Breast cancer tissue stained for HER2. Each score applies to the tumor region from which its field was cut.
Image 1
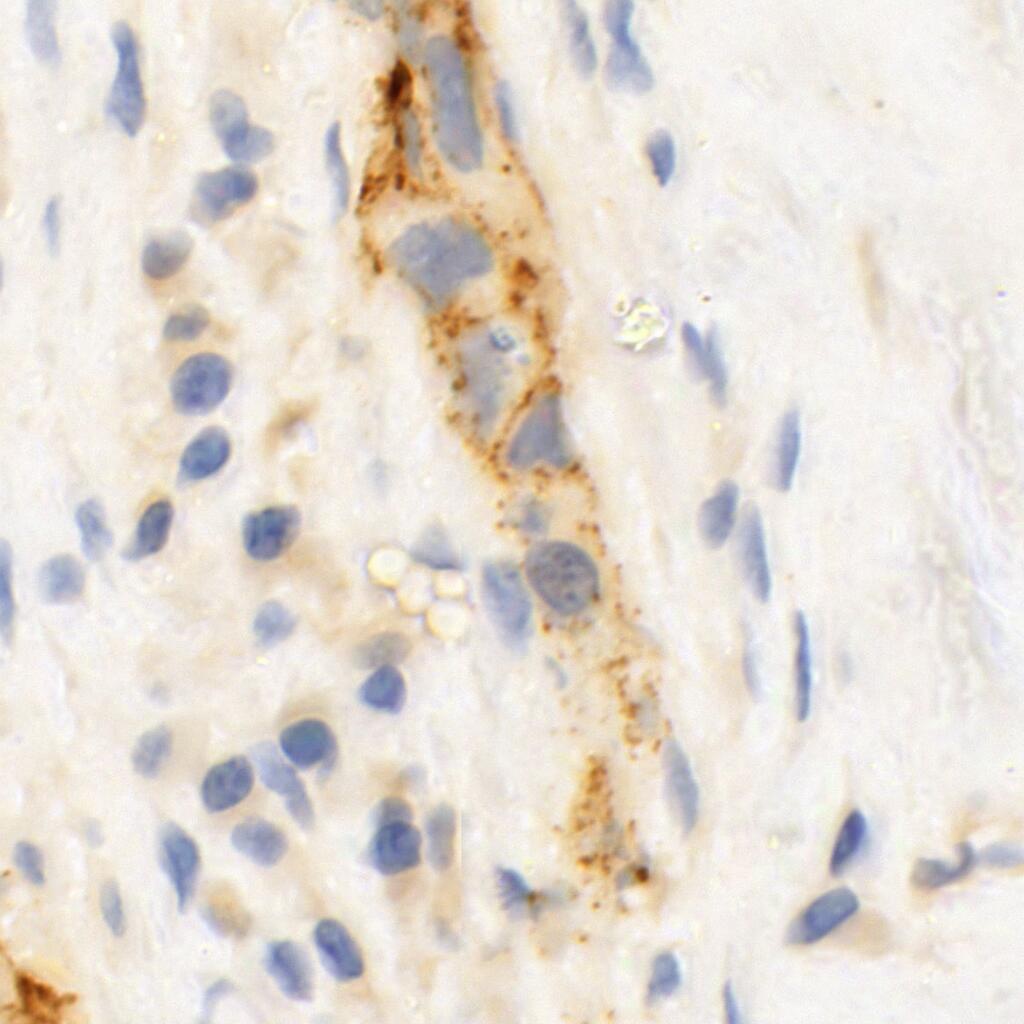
{"region_her2_ihc_score": "1+", "interpretation": "negative"}
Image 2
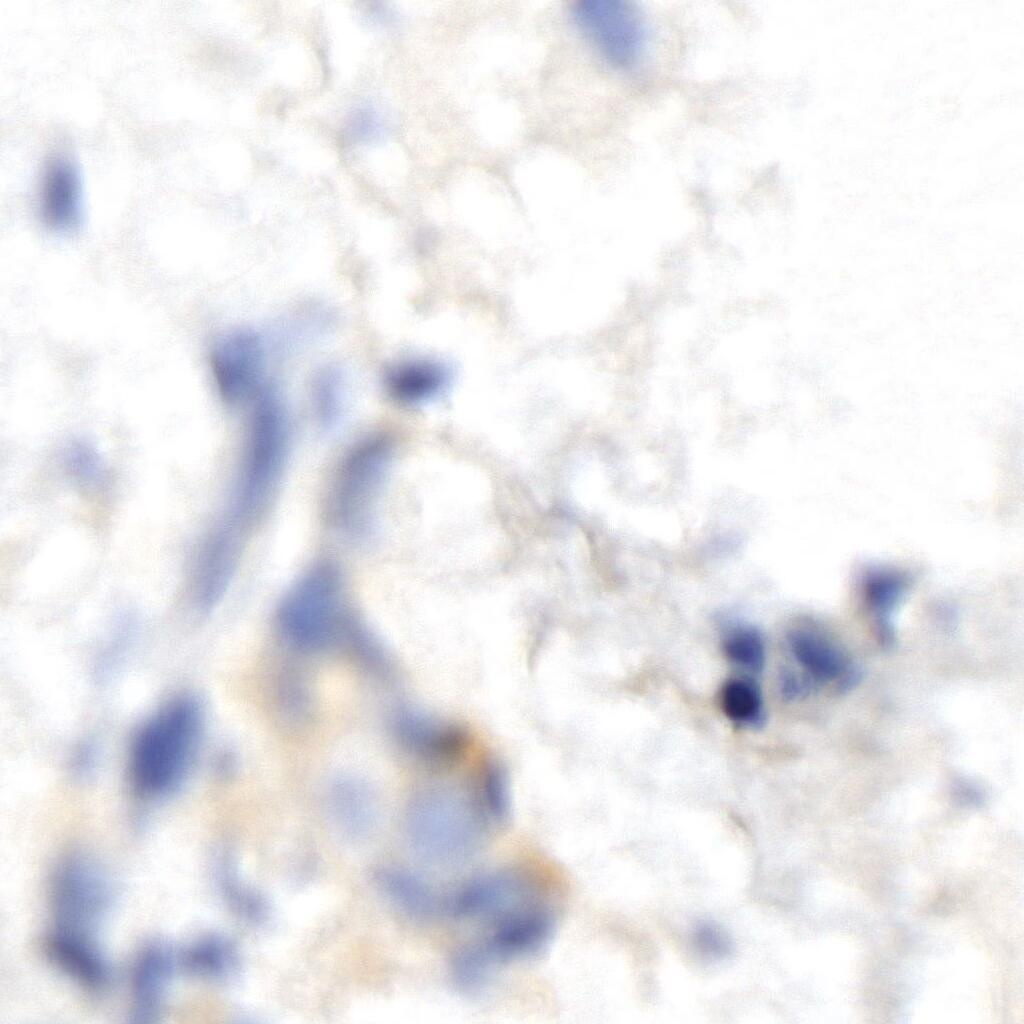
{"region_her2_ihc_score": "0", "interpretation": "negative"}
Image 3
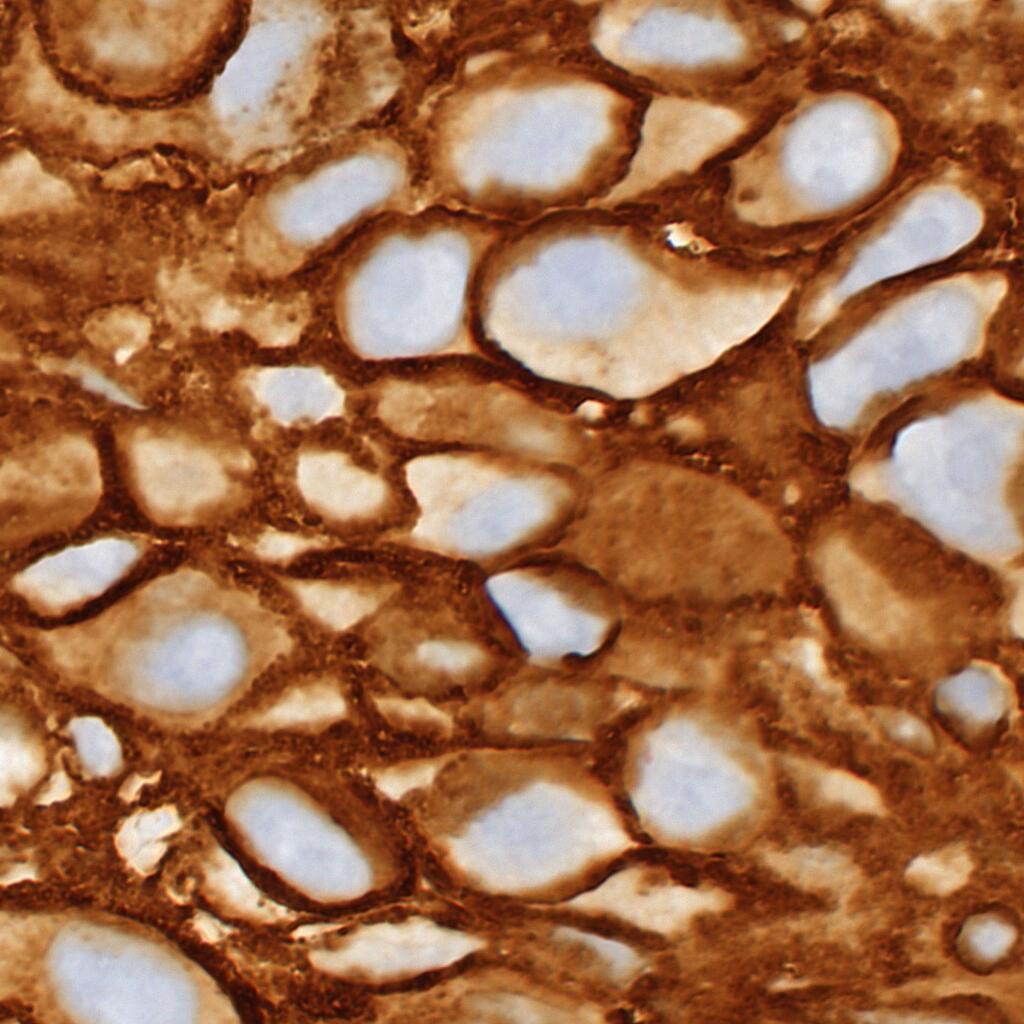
{"region_her2_ihc_score": "3+", "interpretation": "positive"}
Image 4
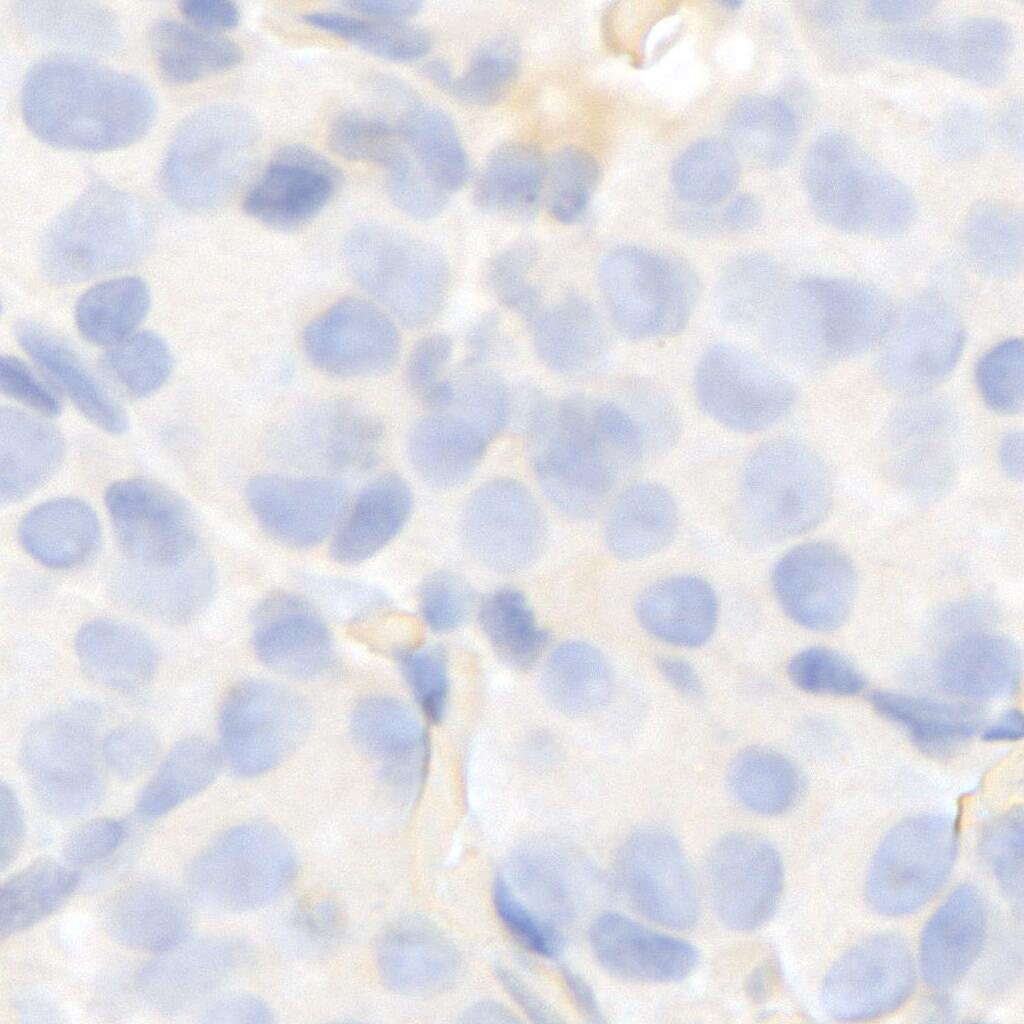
{"region_her2_score": "0", "interpretation": "negative"}